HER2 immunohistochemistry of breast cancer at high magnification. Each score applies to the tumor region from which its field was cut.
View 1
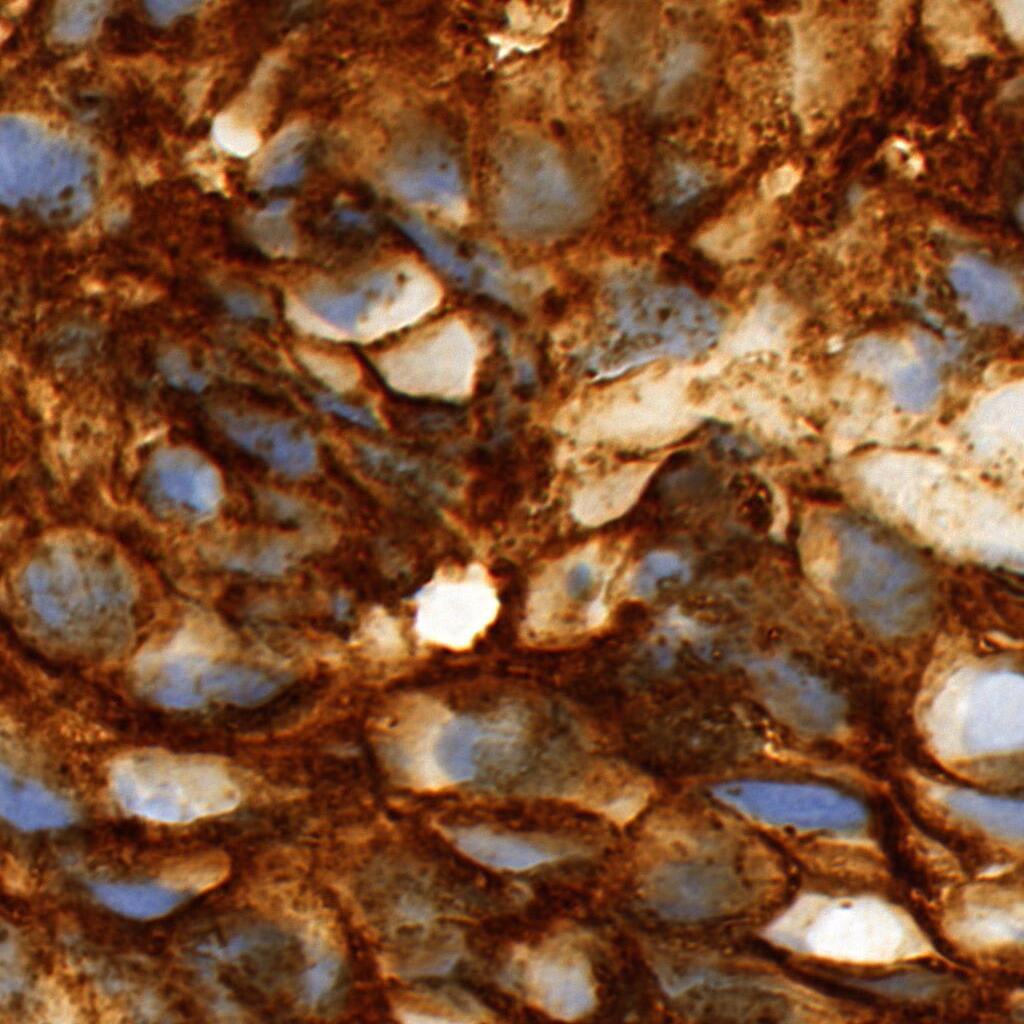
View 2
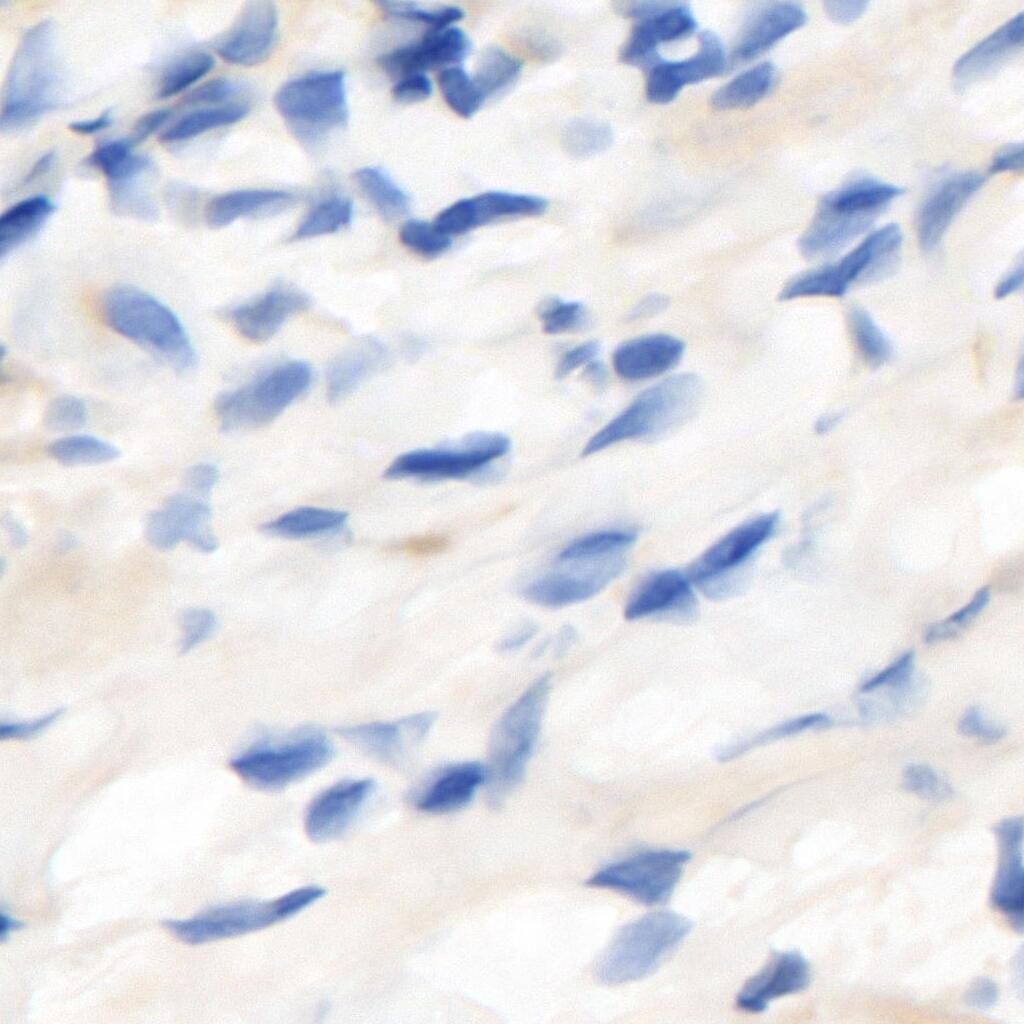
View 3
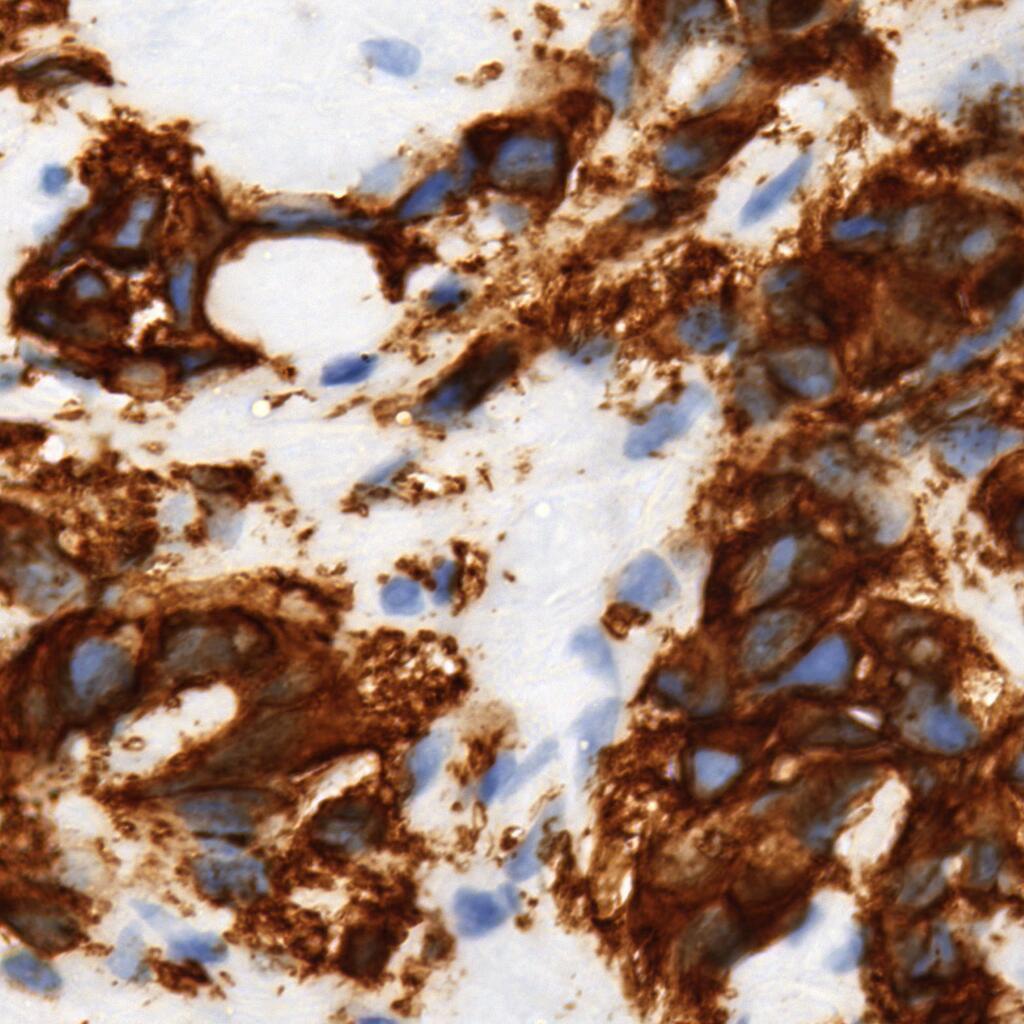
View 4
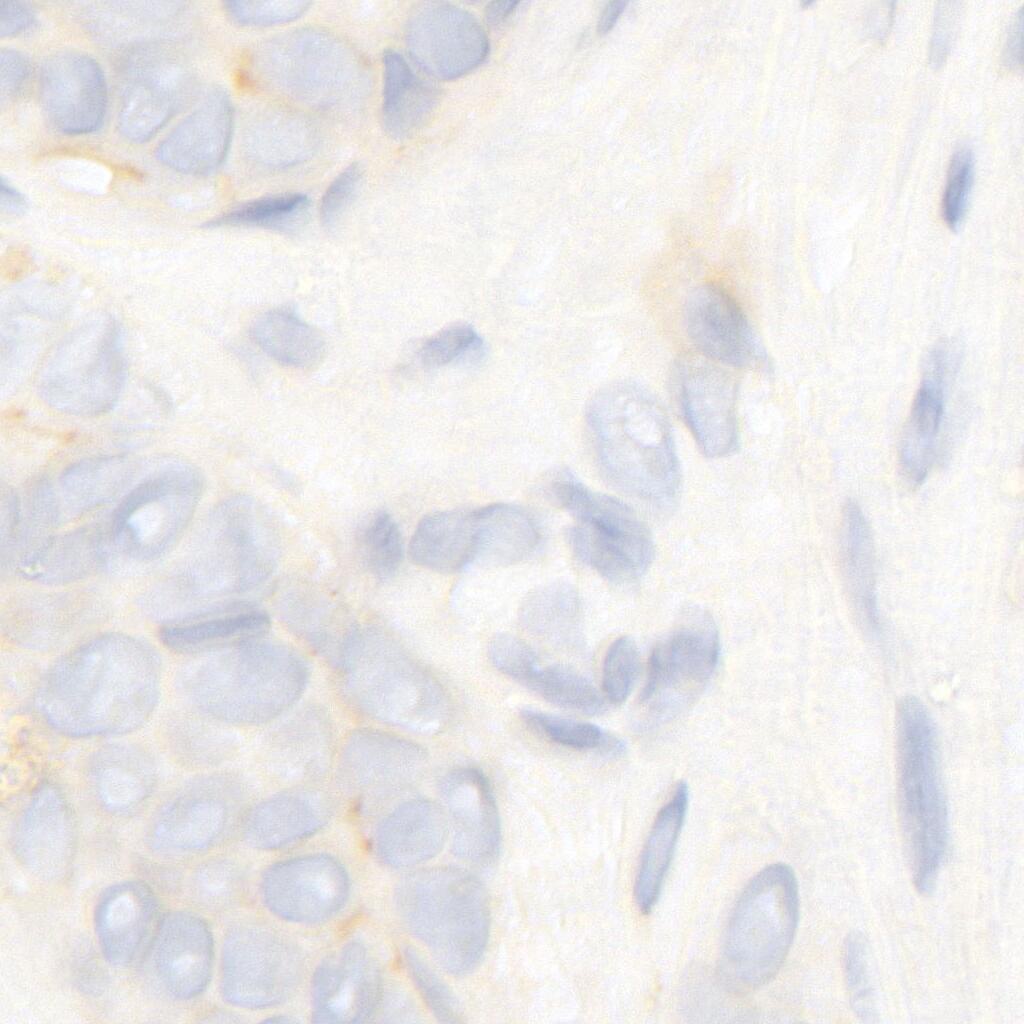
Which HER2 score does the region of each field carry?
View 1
The region scores 3+, a score defined as strong, complete circumferential membrane staining in more than 10% of tumor cells. The result is positive.
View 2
Region's HER2 IHC score: 0, negative.
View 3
The region scores 3+, which is positive.
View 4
The region is negative for HER2 by immunohistochemistry (score 0).